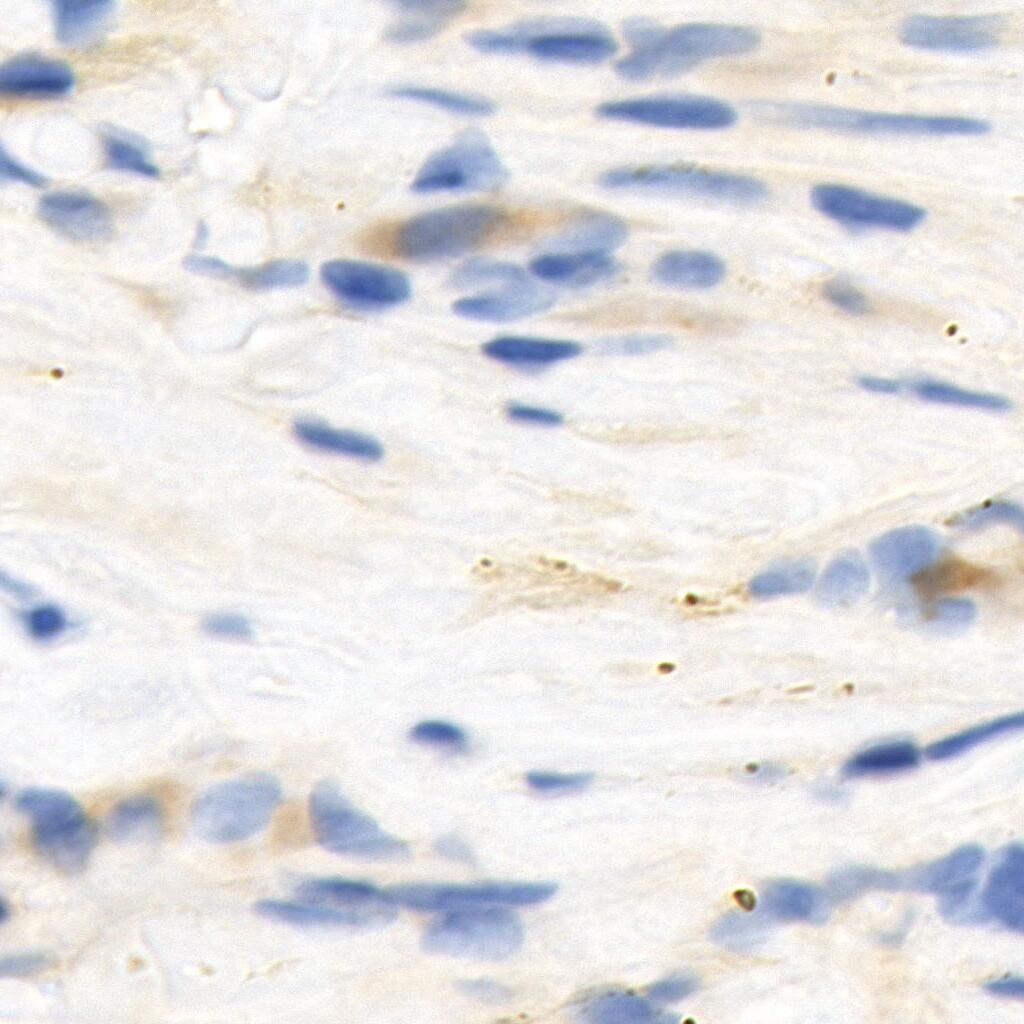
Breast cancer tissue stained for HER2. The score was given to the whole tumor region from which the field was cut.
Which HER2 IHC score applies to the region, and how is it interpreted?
The region scores 0, which is negative. One field does not decide a patient's score, which is read over all tumor cells in the specimen.